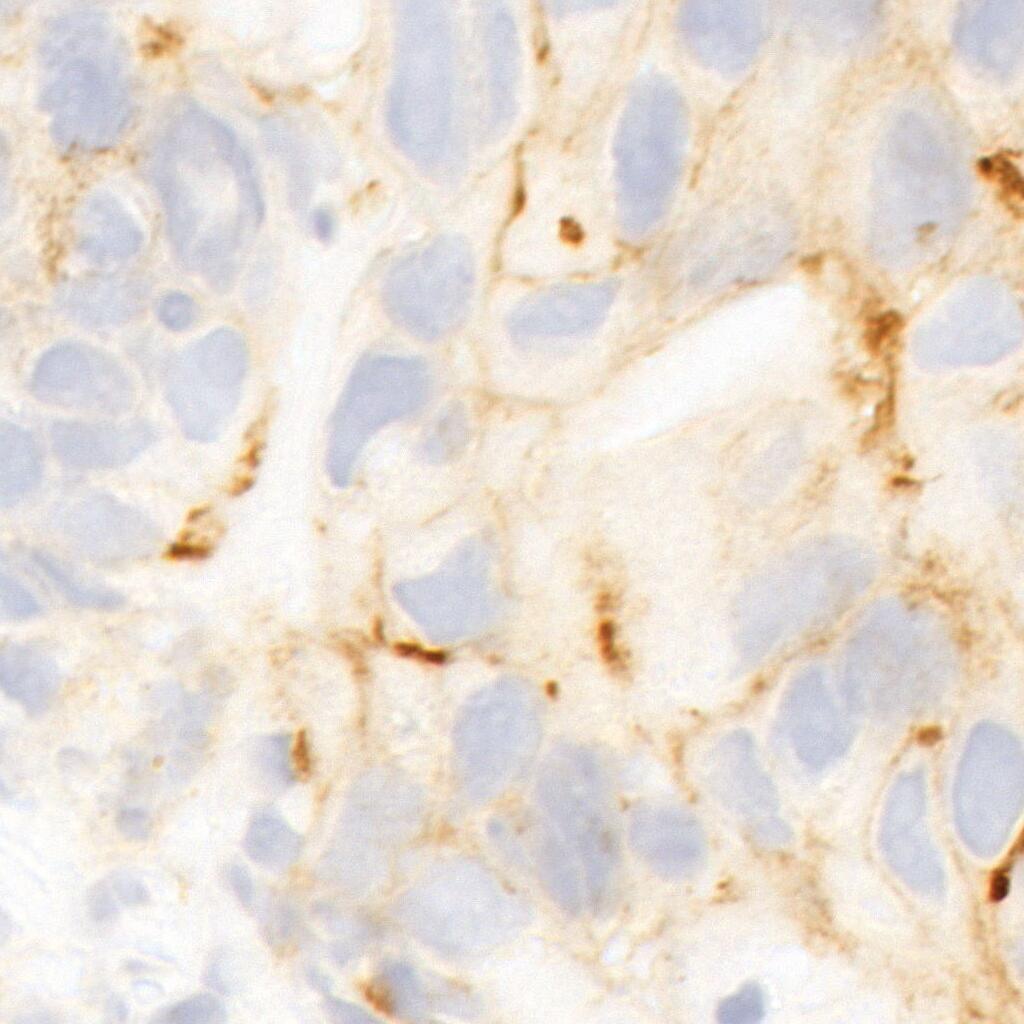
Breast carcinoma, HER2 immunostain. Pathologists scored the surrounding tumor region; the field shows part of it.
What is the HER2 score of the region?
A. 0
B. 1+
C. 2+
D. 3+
B. 1+